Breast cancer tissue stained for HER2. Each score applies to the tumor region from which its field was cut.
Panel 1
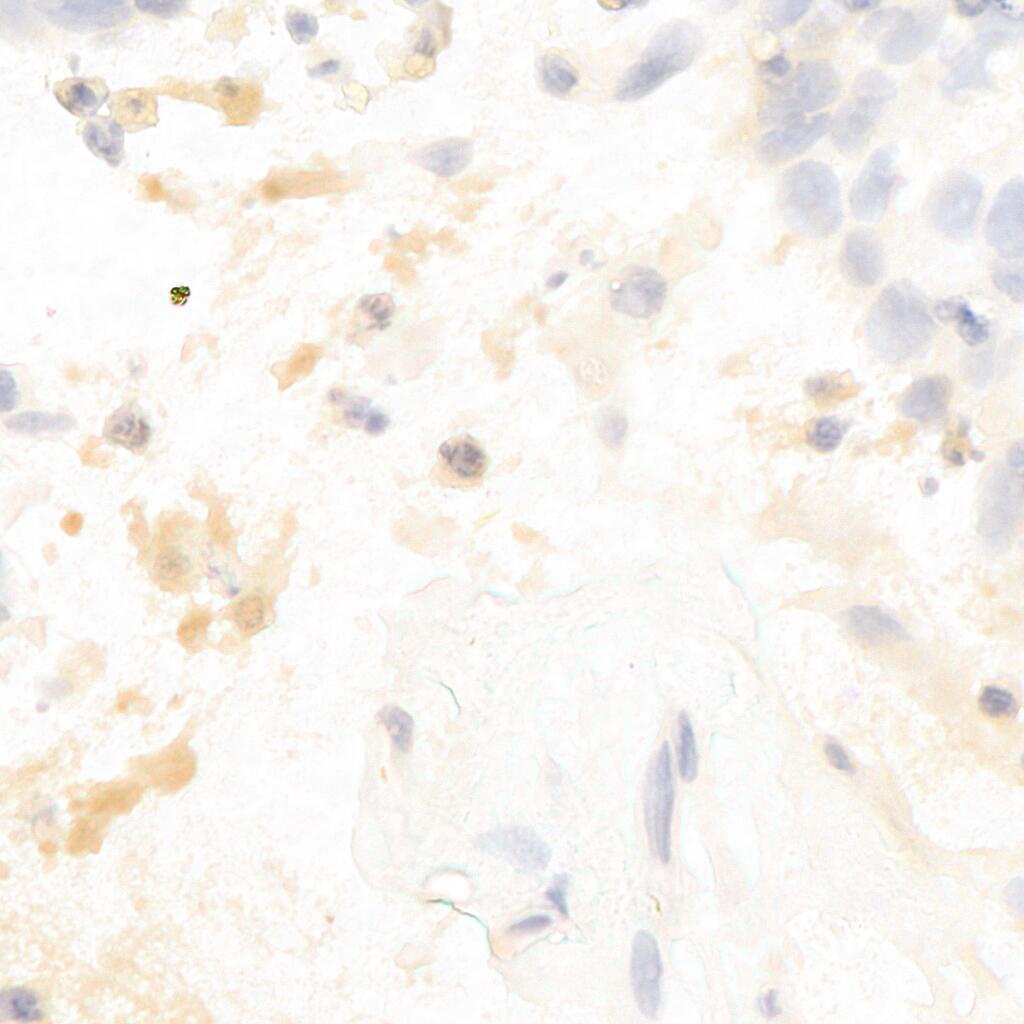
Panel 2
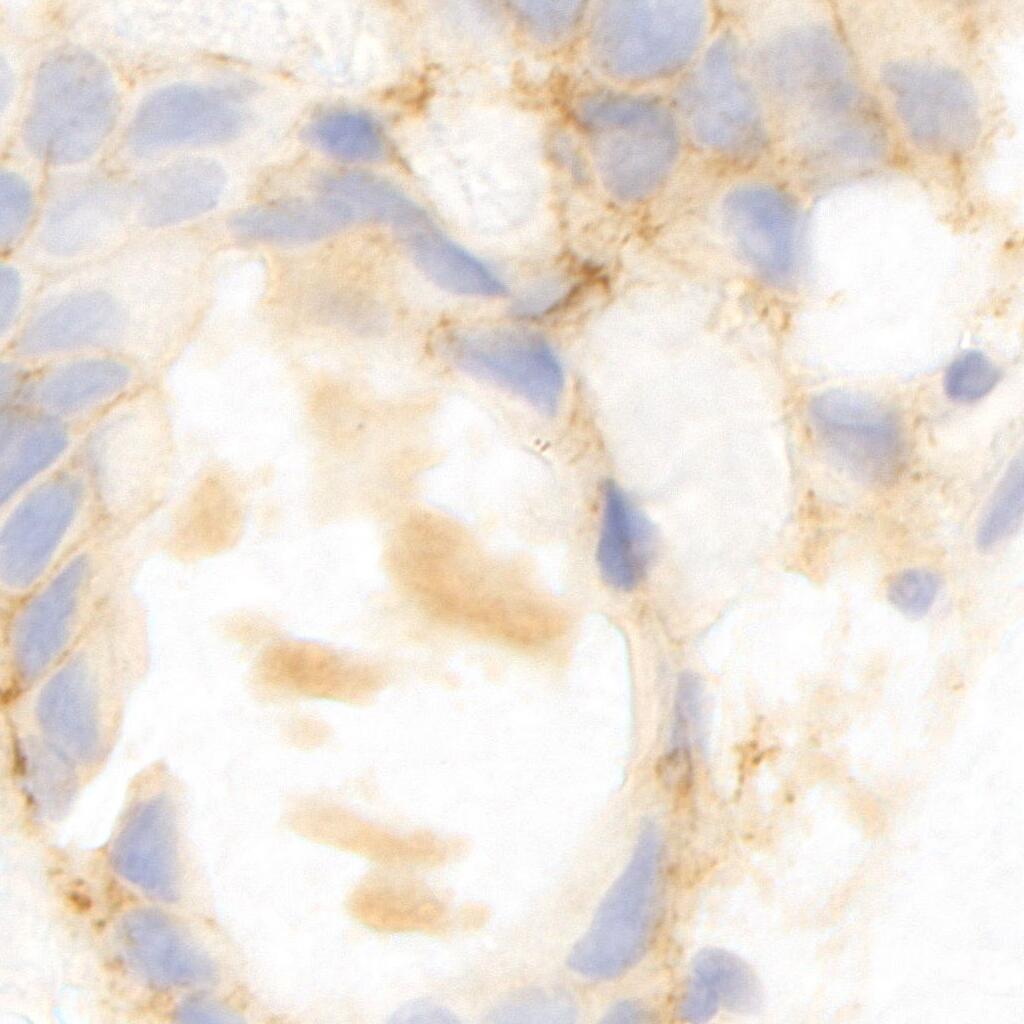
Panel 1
Region's HER2 IHC score: 0
Interpretation: negative
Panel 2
HER2 score of the region: 1+
Interpretation: negative